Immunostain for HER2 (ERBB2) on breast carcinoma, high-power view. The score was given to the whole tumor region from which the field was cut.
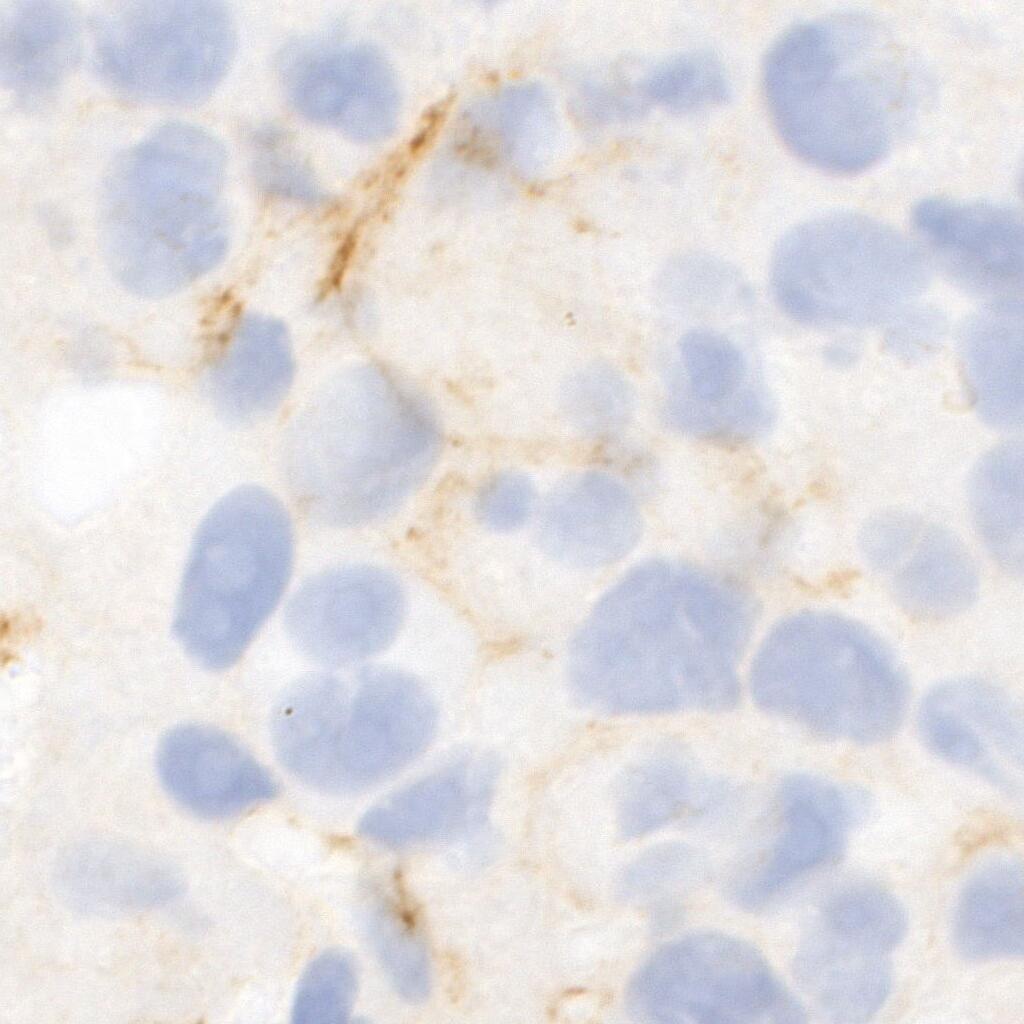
Region's HER2 IHC score: 1+, negative. This score means faint or weak, incomplete membrane staining.